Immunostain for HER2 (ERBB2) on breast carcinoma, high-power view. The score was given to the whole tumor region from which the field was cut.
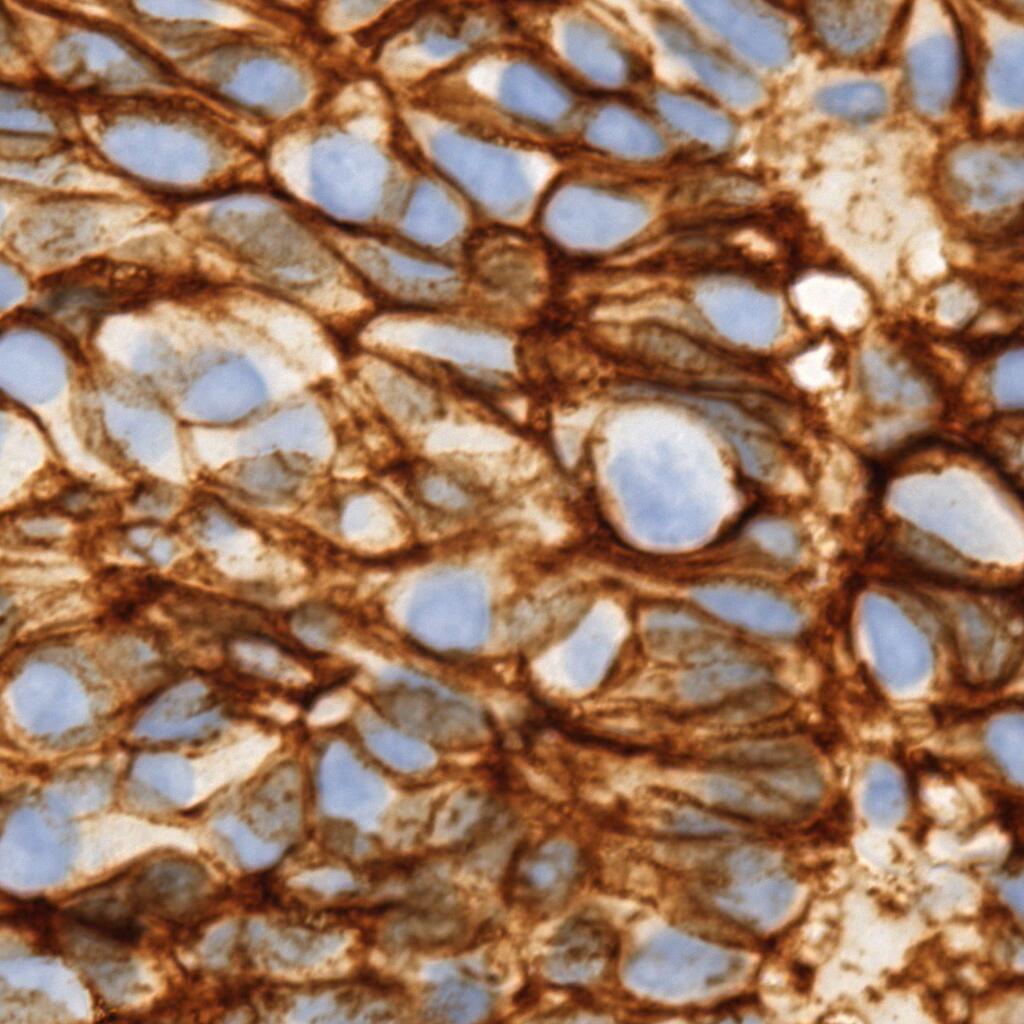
{"region_her2_score": "3+", "interpretation": "positive"}